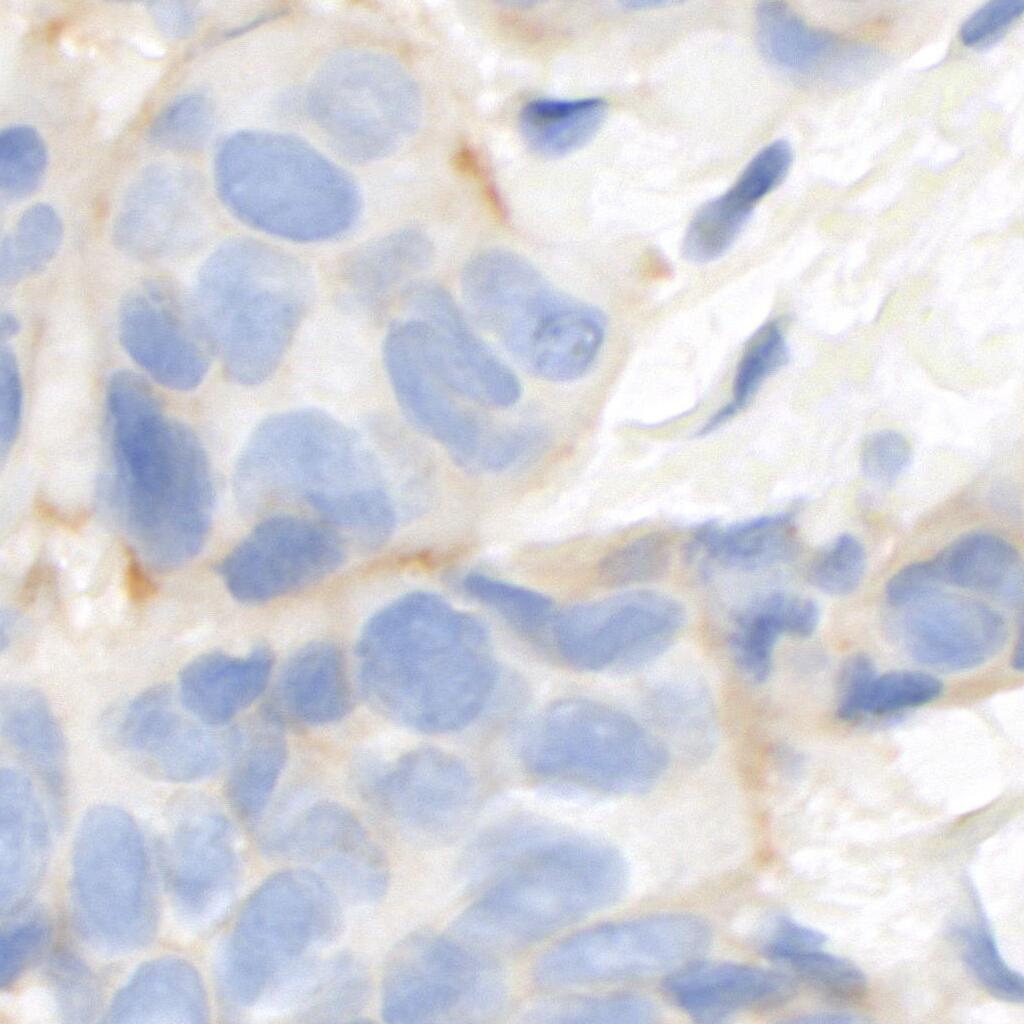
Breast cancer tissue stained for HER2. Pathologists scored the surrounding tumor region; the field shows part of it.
HER2 score of the region: 1+
Interpretation: negative